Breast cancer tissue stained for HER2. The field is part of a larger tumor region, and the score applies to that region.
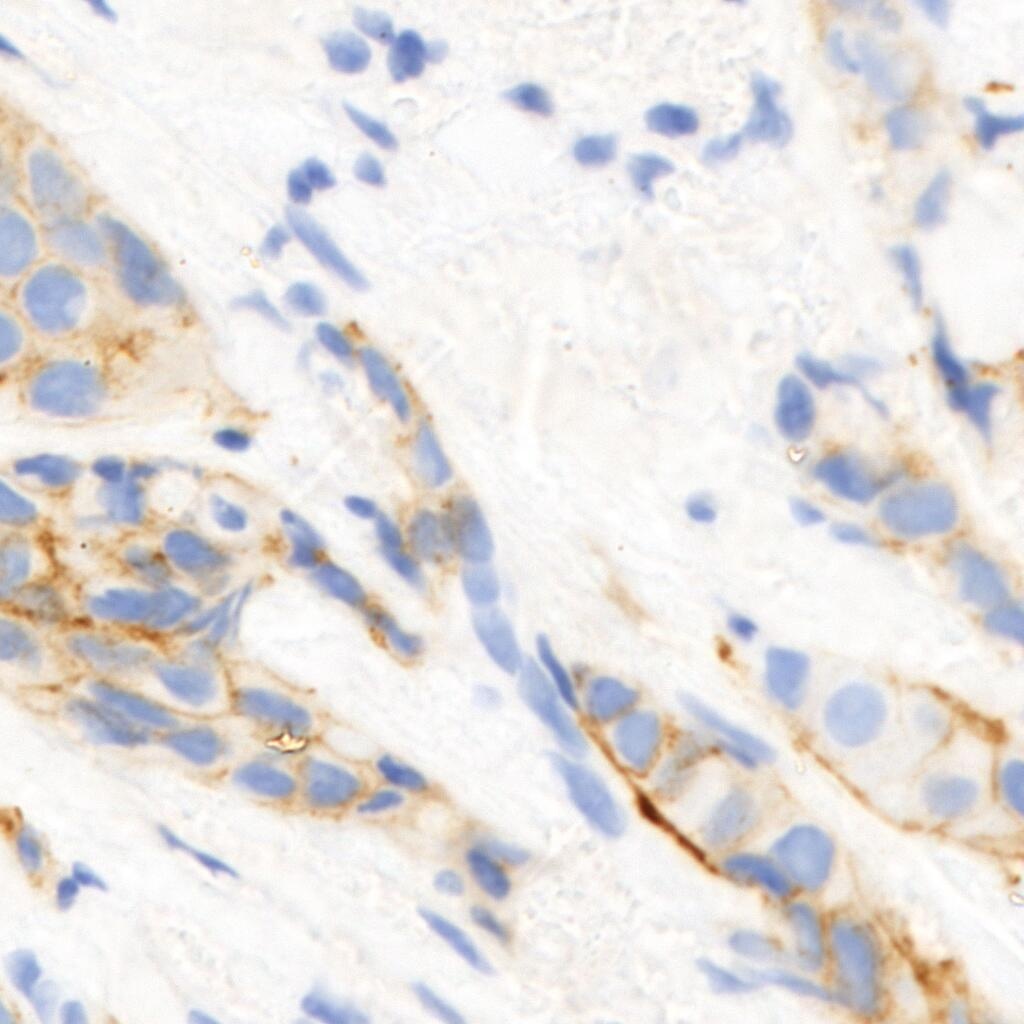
IHC score of the tumor region: 2+, equivocal.